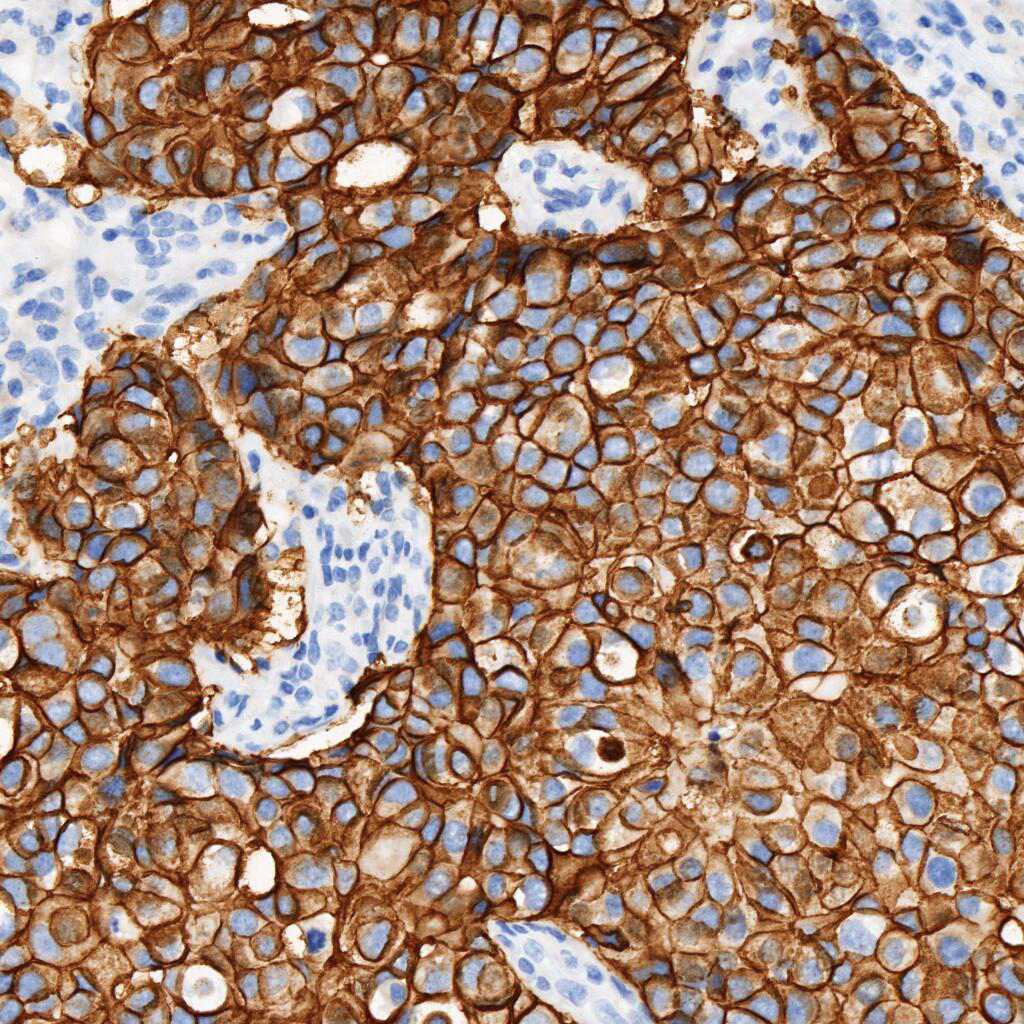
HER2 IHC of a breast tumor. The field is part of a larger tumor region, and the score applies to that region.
HER2 score of the region: 3+, positive.